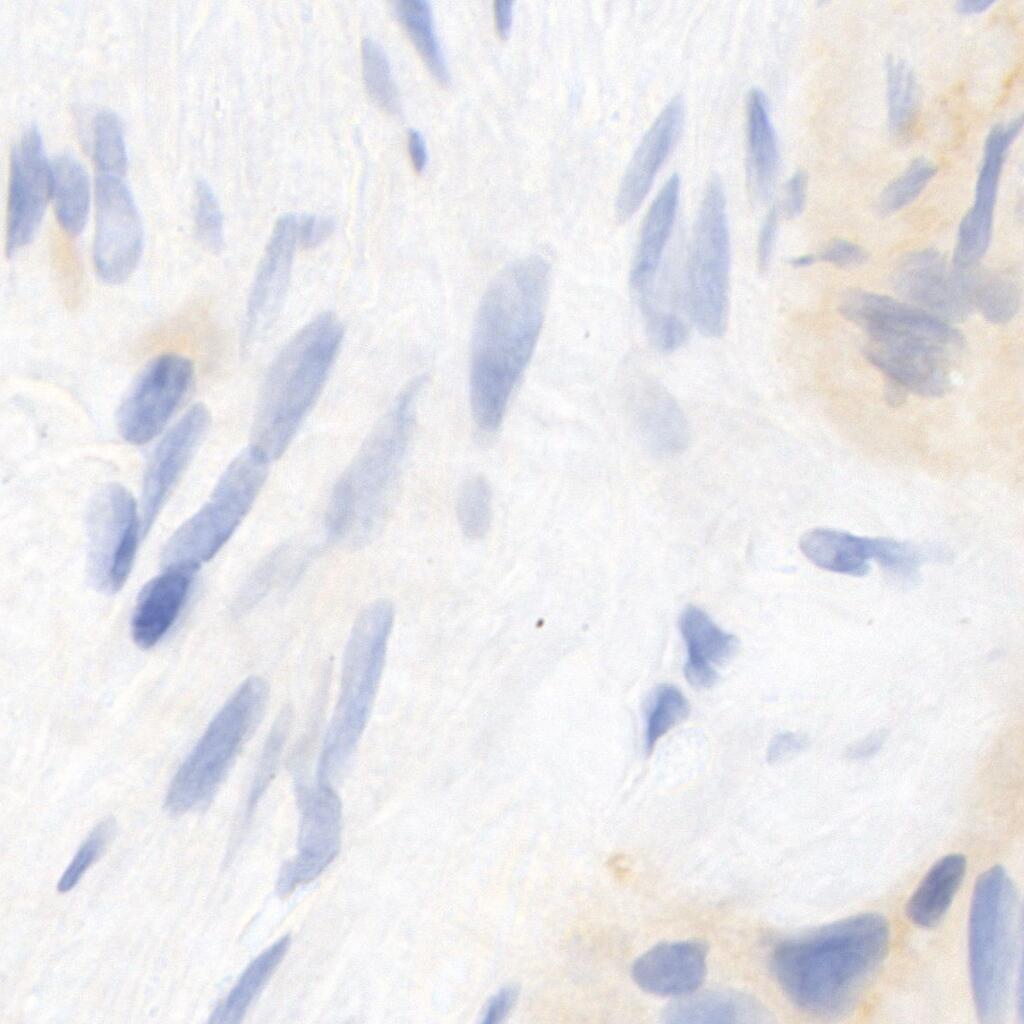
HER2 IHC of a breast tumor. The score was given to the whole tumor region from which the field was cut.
Region's HER2 IHC score: 0 (negative).